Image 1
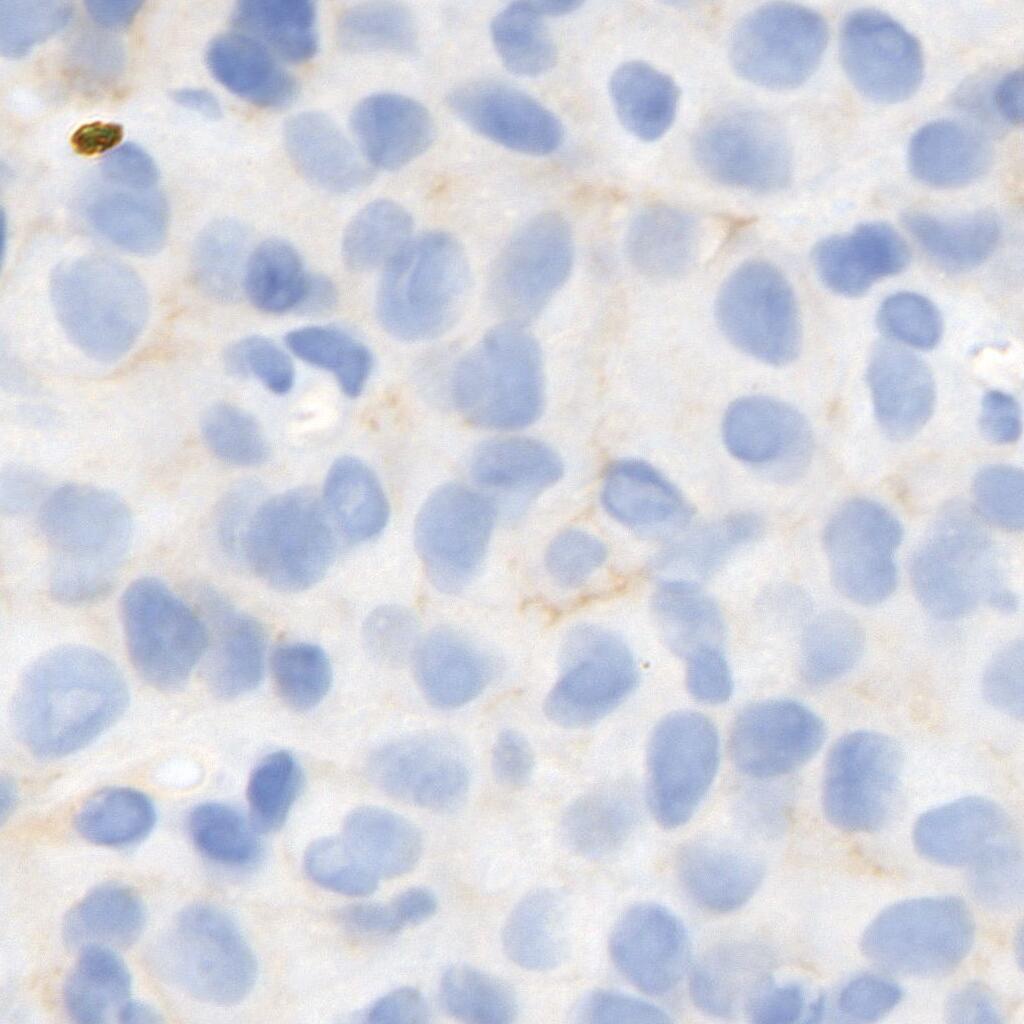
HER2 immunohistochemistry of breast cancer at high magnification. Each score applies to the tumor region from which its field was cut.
The region is negative for HER2 by immunohistochemistry (score 0).
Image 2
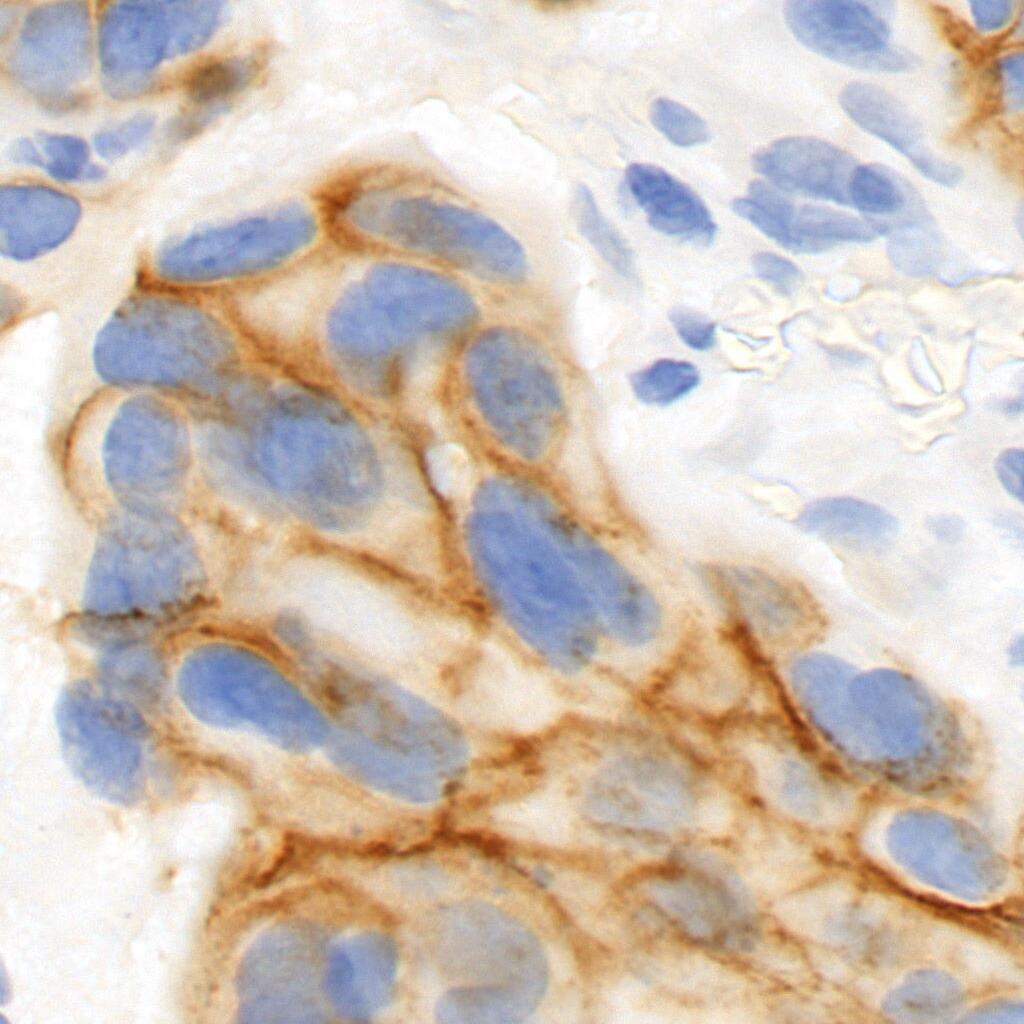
IHC score of the tumor region: 2+, equivocal.